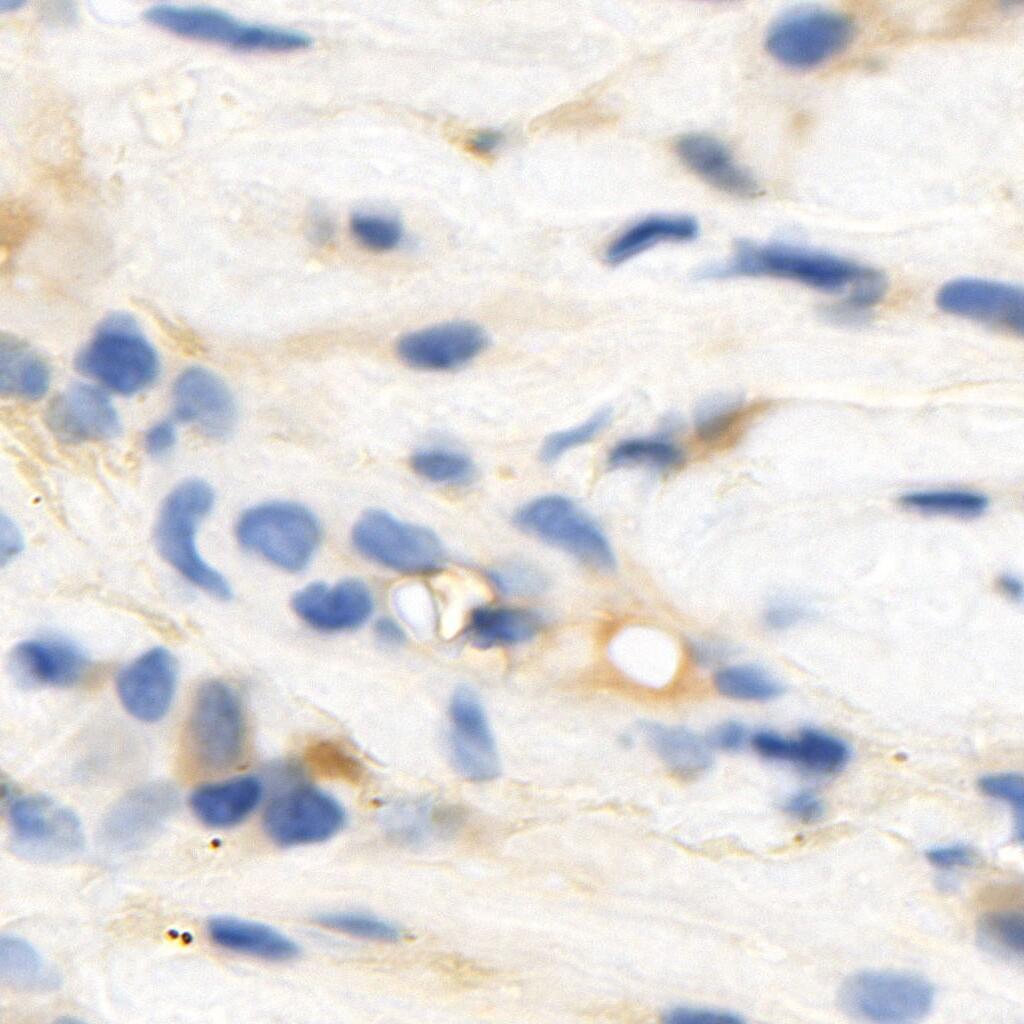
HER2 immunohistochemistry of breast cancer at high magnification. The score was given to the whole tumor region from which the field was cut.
HER2 score of the region: 0
Interpretation: negative